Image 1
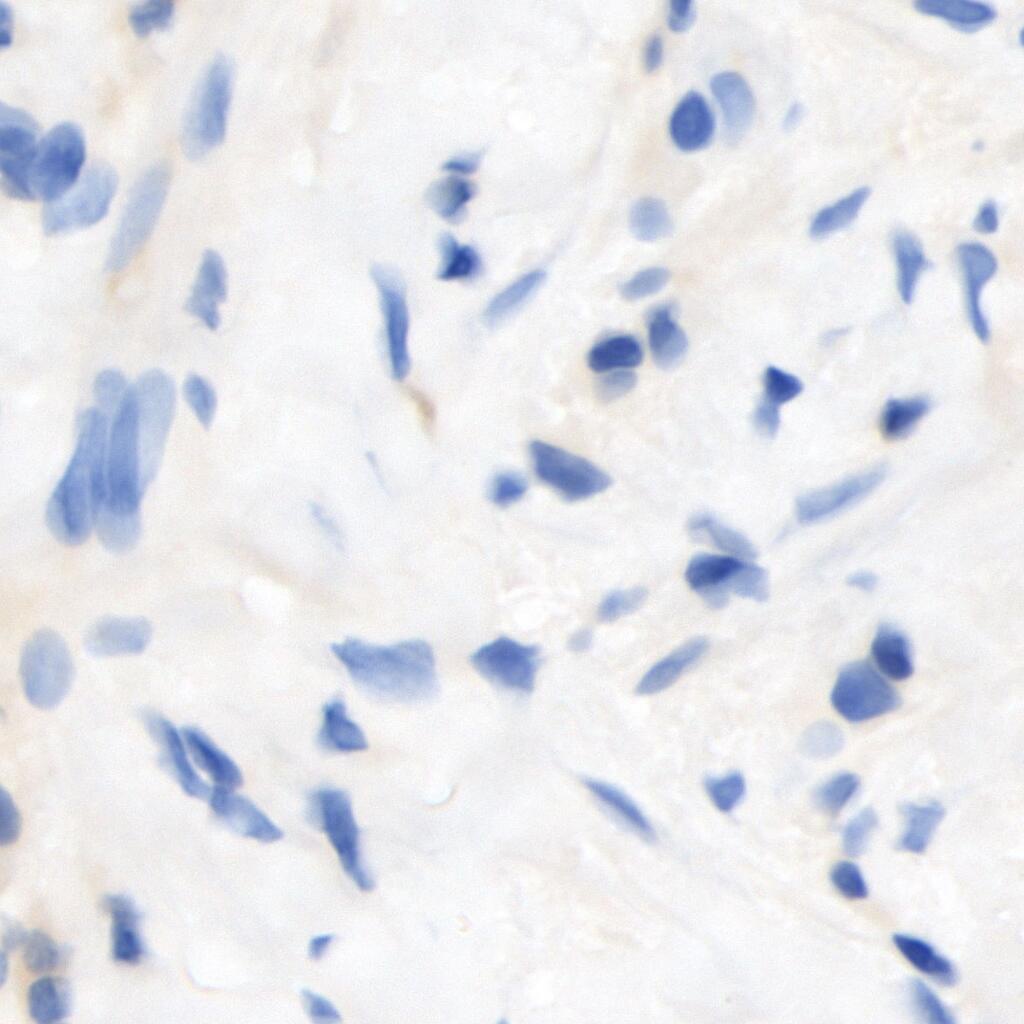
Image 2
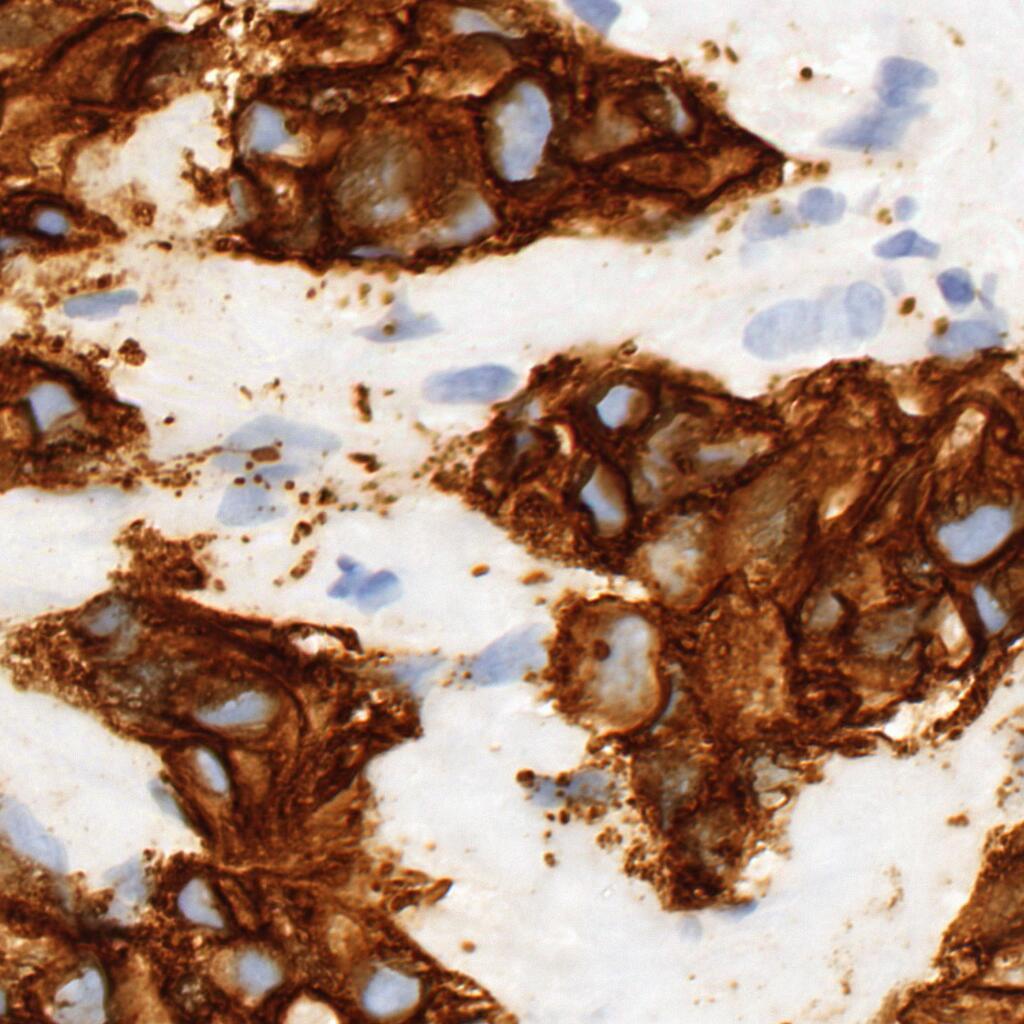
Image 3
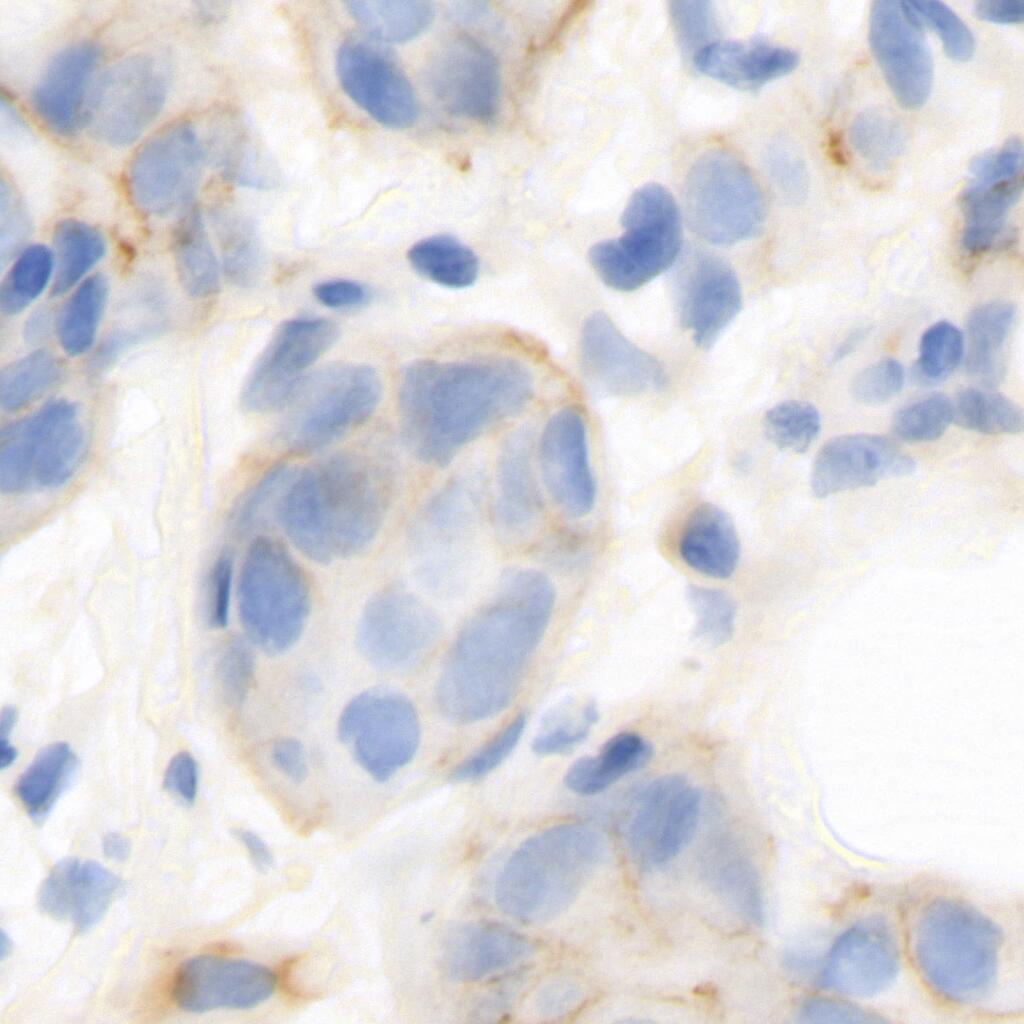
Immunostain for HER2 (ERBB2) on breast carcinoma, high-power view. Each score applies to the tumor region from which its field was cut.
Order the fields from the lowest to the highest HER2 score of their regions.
Image 1 (0), Image 3 (1+), Image 2 (3+).
Image 1: negative.
Image 2: positive.
Image 3: negative.